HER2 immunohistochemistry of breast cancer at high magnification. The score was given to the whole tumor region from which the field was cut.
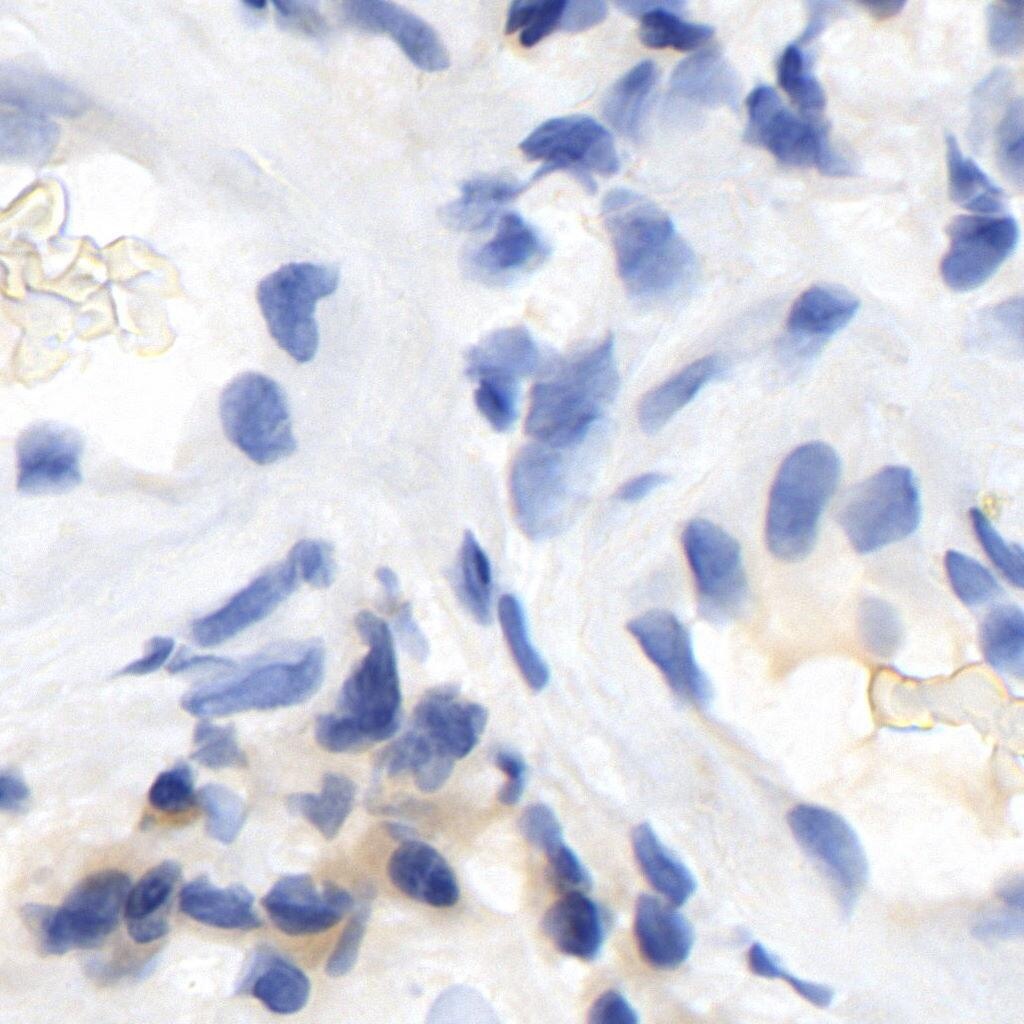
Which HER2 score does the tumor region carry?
The region is negative for HER2 by immunohistochemistry (score 0).